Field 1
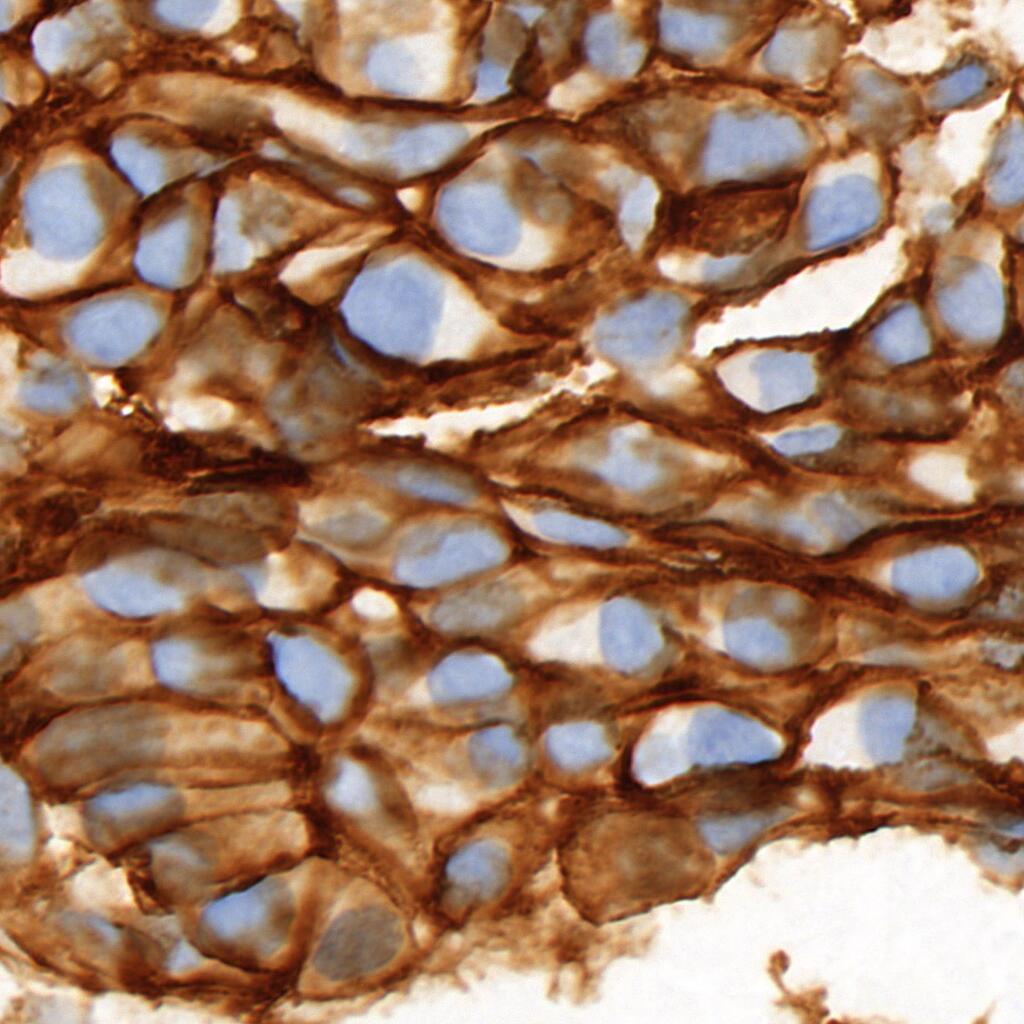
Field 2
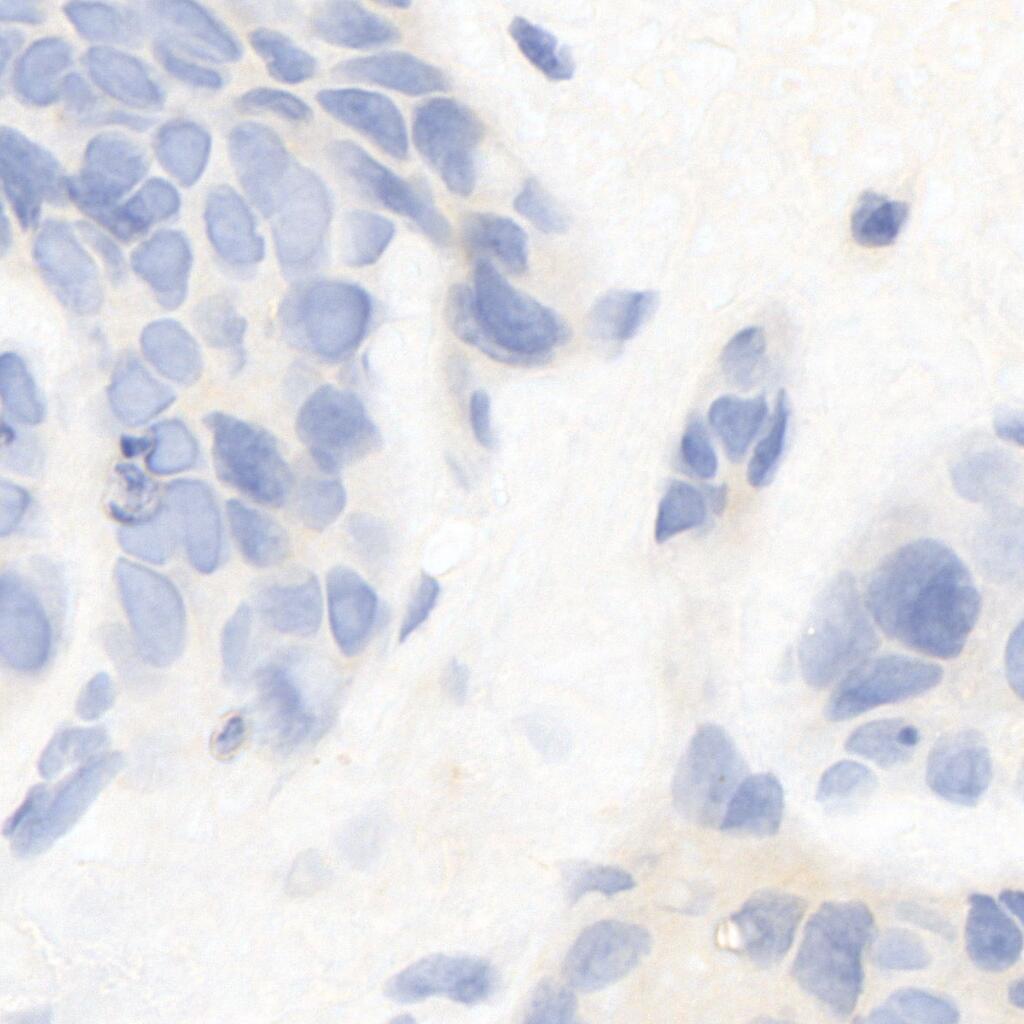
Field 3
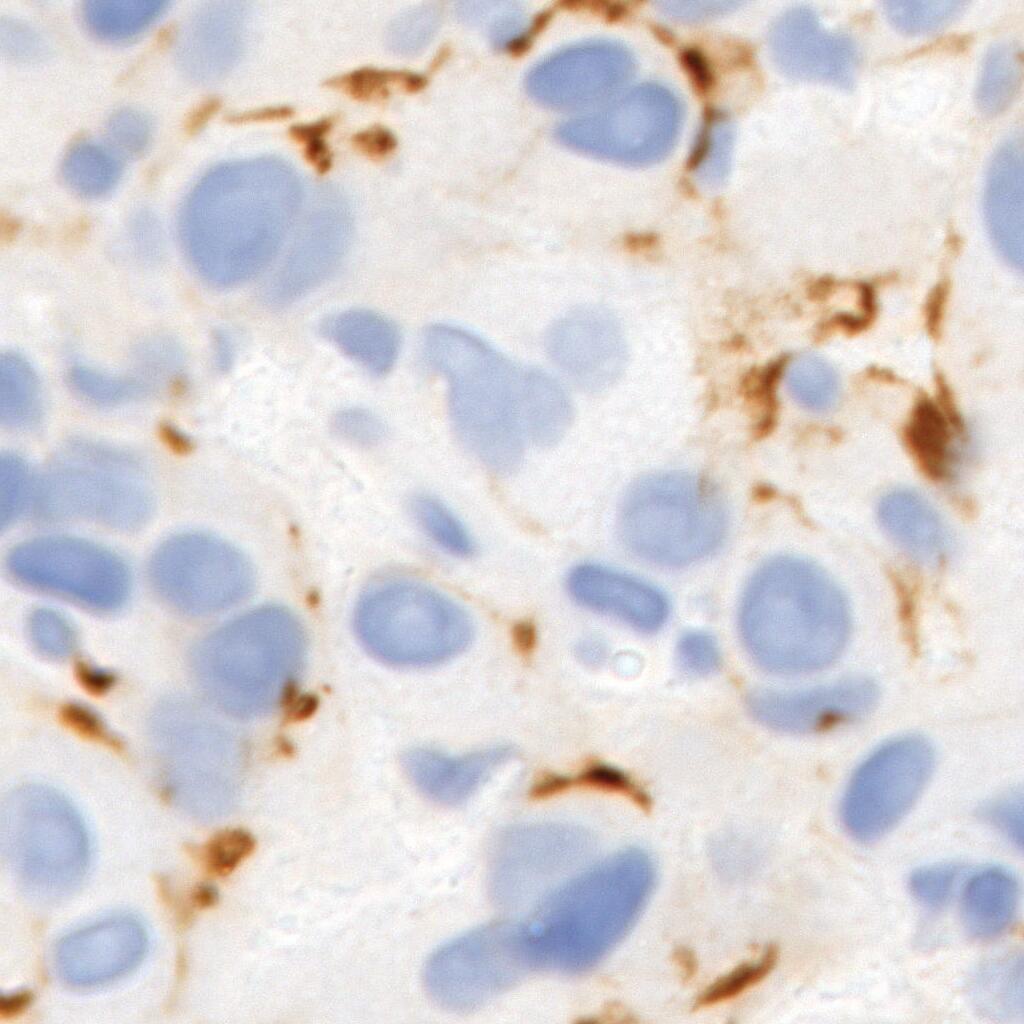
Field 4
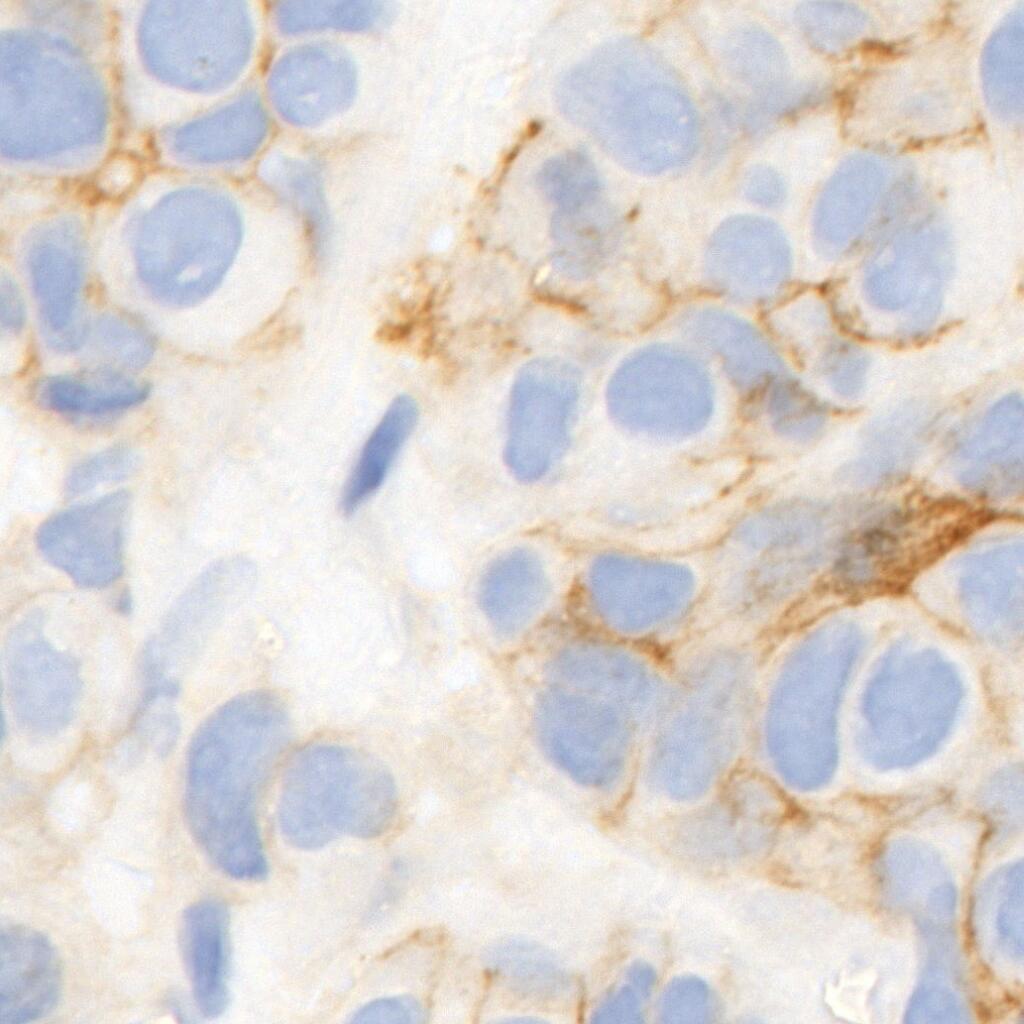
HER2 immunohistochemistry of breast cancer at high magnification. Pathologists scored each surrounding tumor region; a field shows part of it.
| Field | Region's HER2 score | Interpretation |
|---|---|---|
| 1 | 3+ | positive |
| 2 | 0 | negative |
| 3 | 1+ | negative |
| 4 | 1+ | negative |